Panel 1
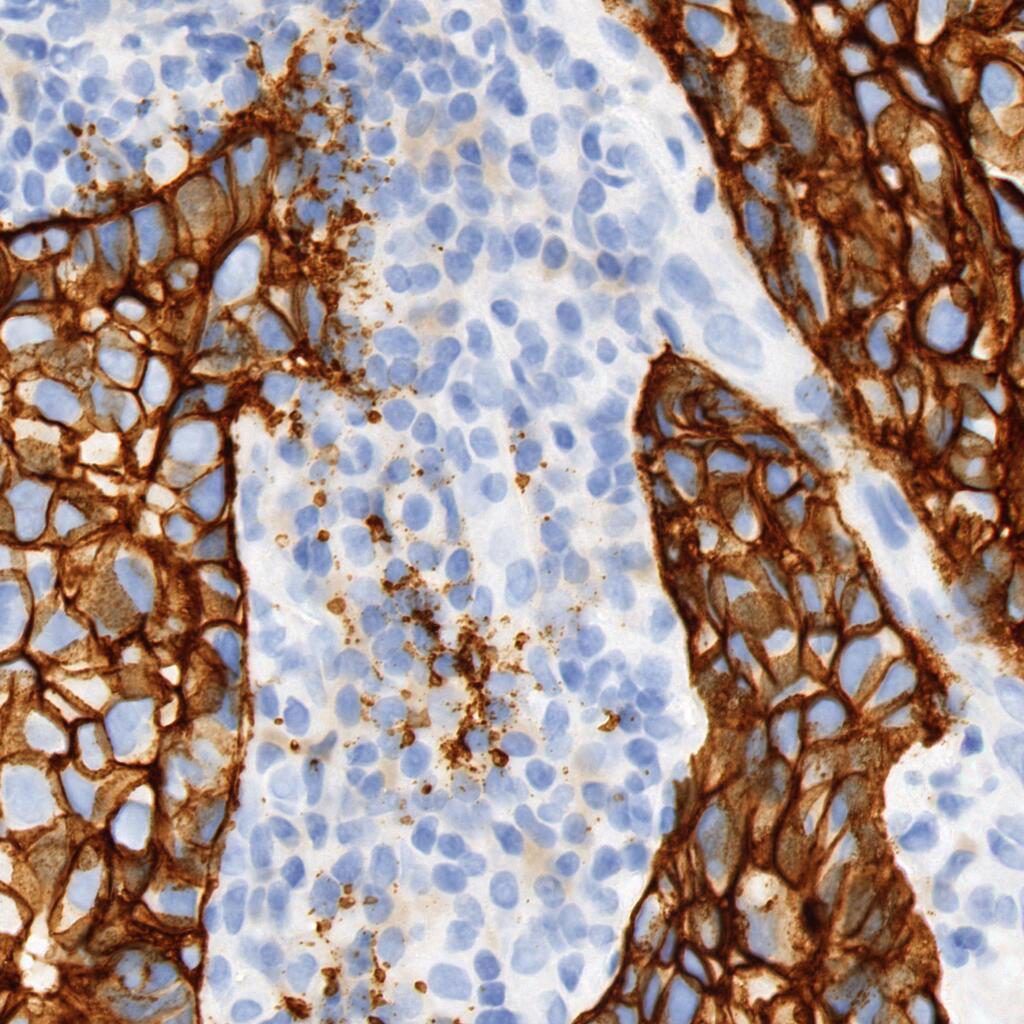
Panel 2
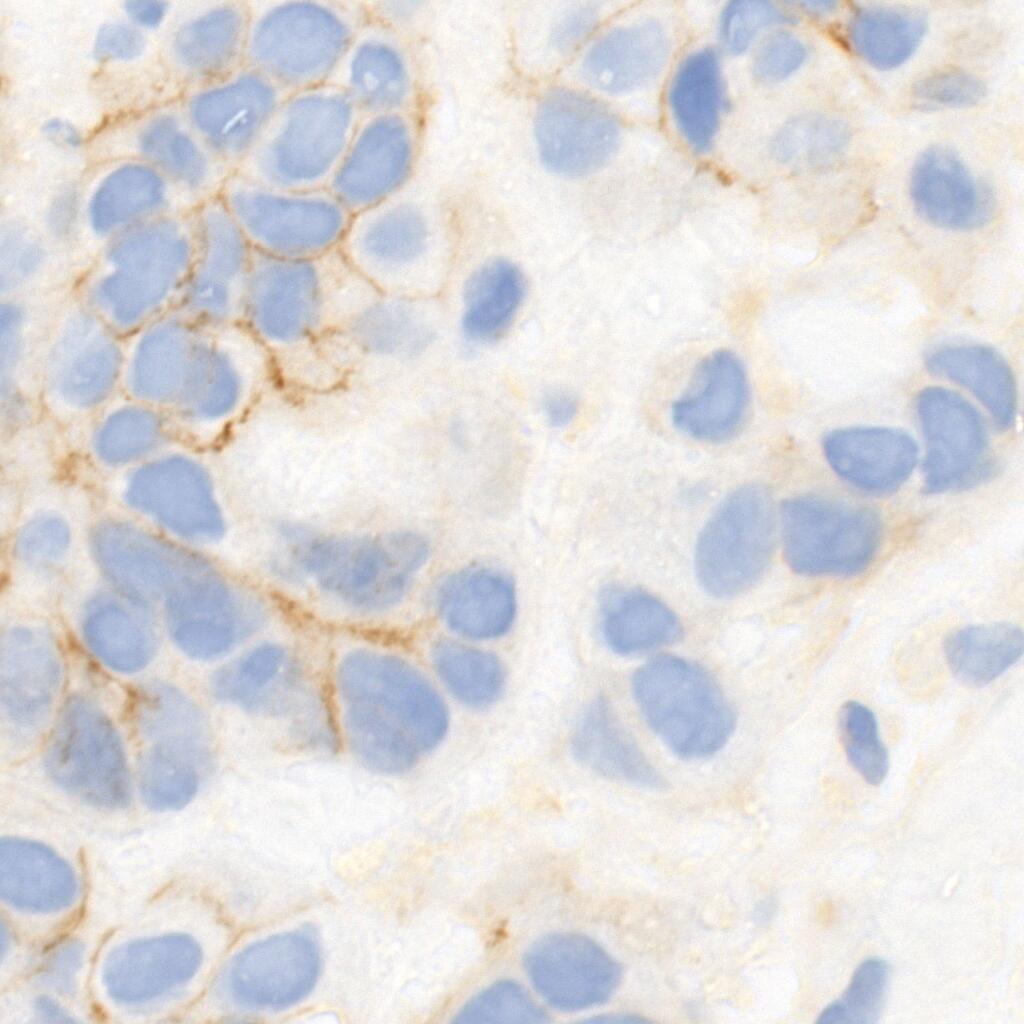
Breast carcinoma, HER2 immunostain.
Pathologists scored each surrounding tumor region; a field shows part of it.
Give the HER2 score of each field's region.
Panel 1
The region scores 3+, which is positive.
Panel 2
Region's HER2 IHC score: 1+, negative. This score means faint or weak, incomplete membrane staining.